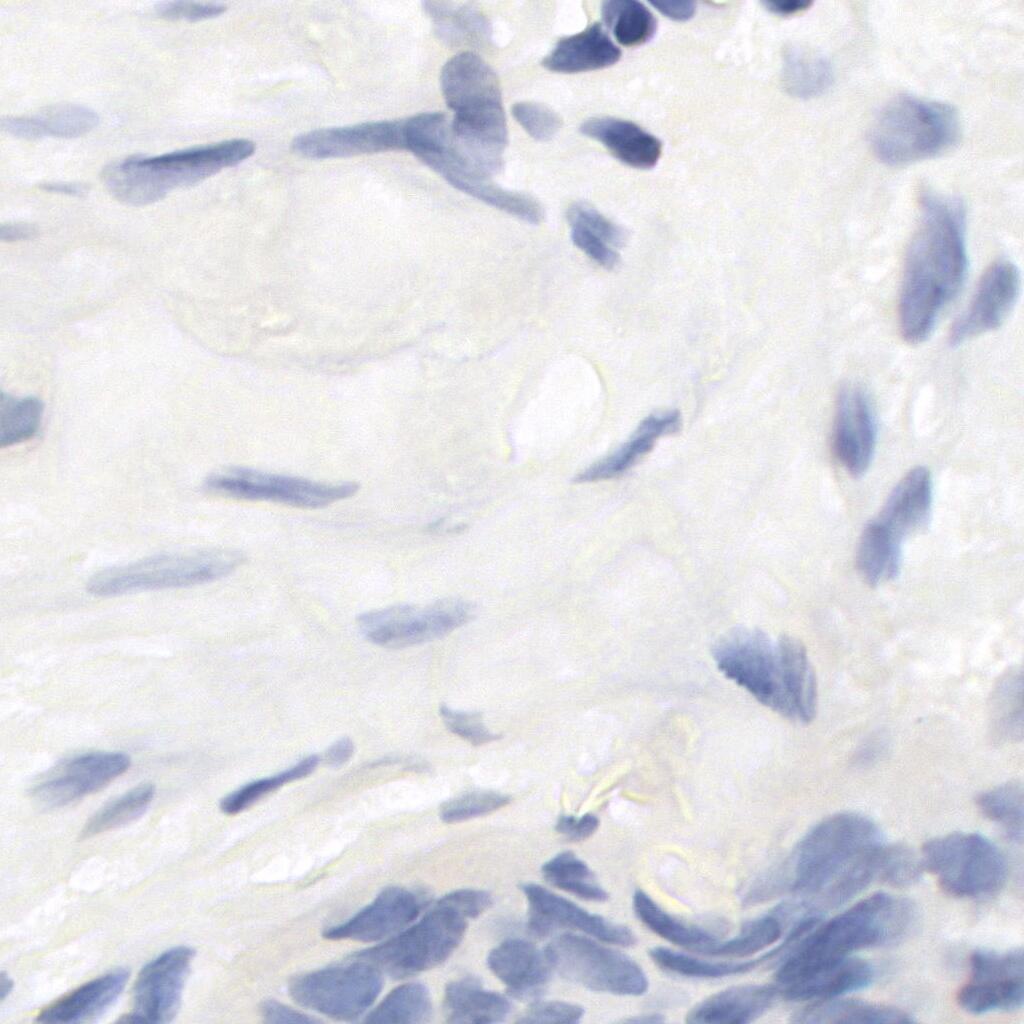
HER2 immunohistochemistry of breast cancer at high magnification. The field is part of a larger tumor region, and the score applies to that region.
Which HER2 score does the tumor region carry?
IHC score of the tumor region: 0 (negative).